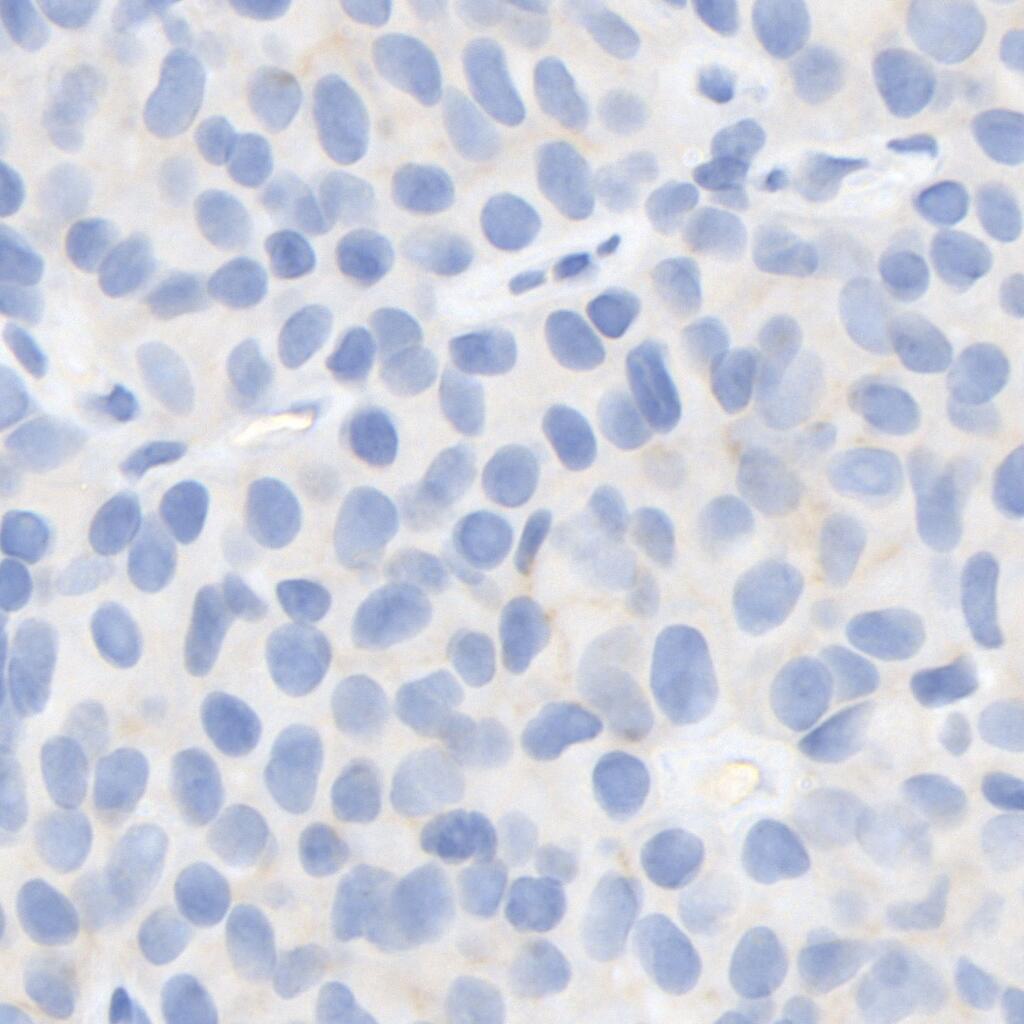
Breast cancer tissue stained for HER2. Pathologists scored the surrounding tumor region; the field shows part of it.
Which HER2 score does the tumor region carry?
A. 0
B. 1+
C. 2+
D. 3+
A. 0